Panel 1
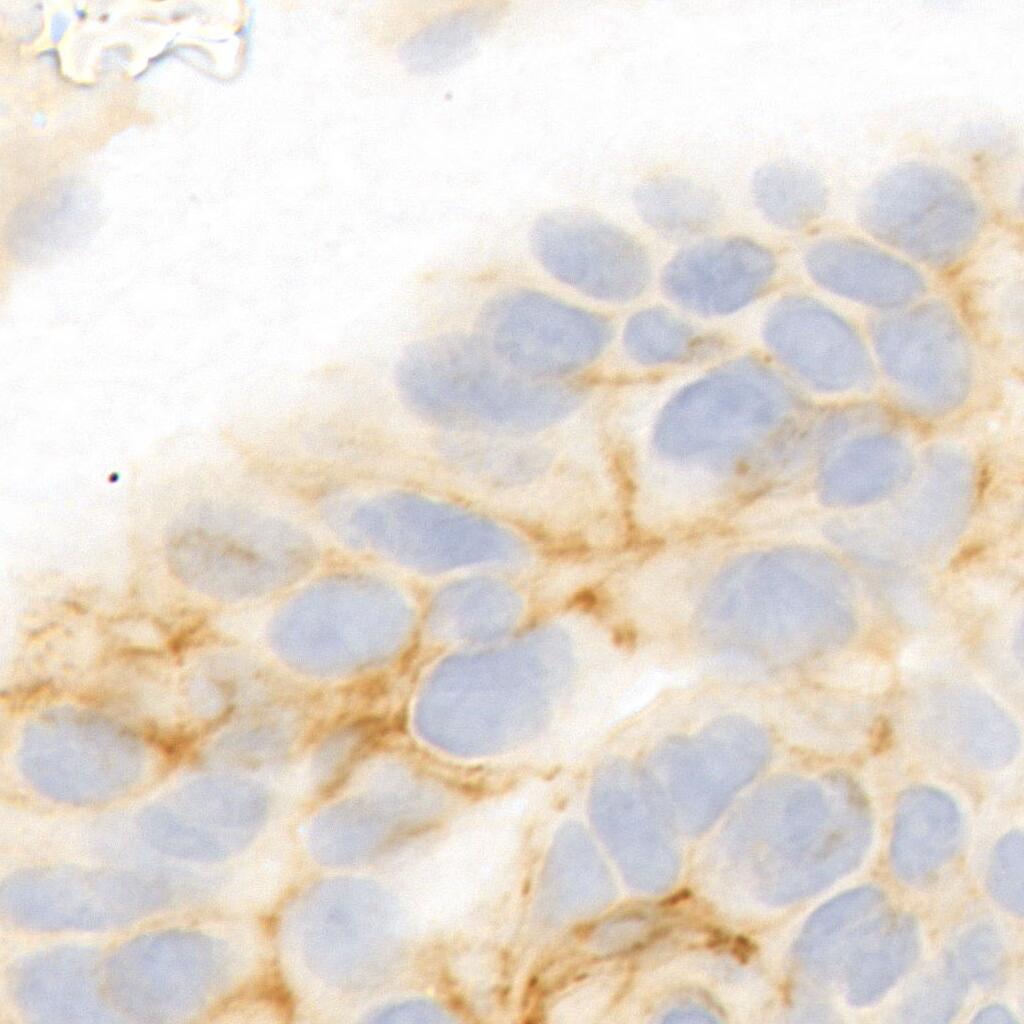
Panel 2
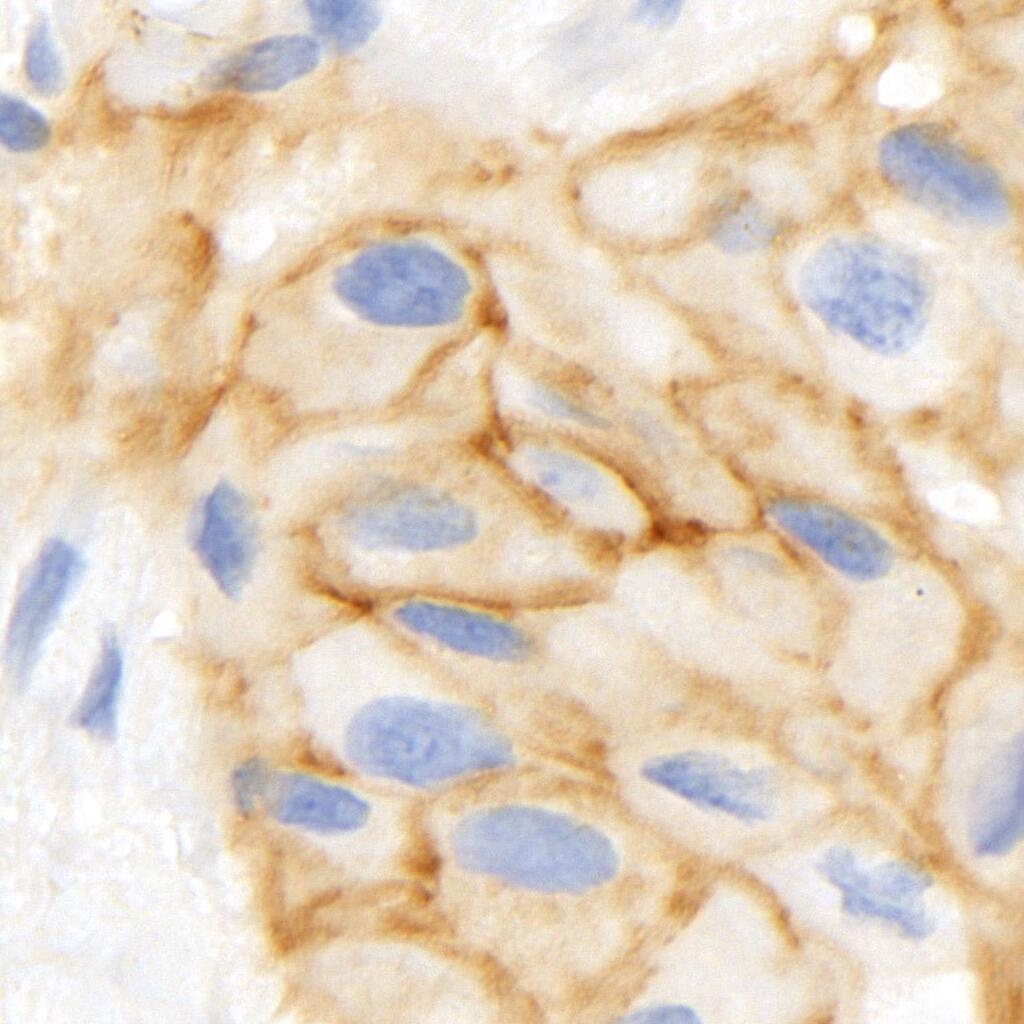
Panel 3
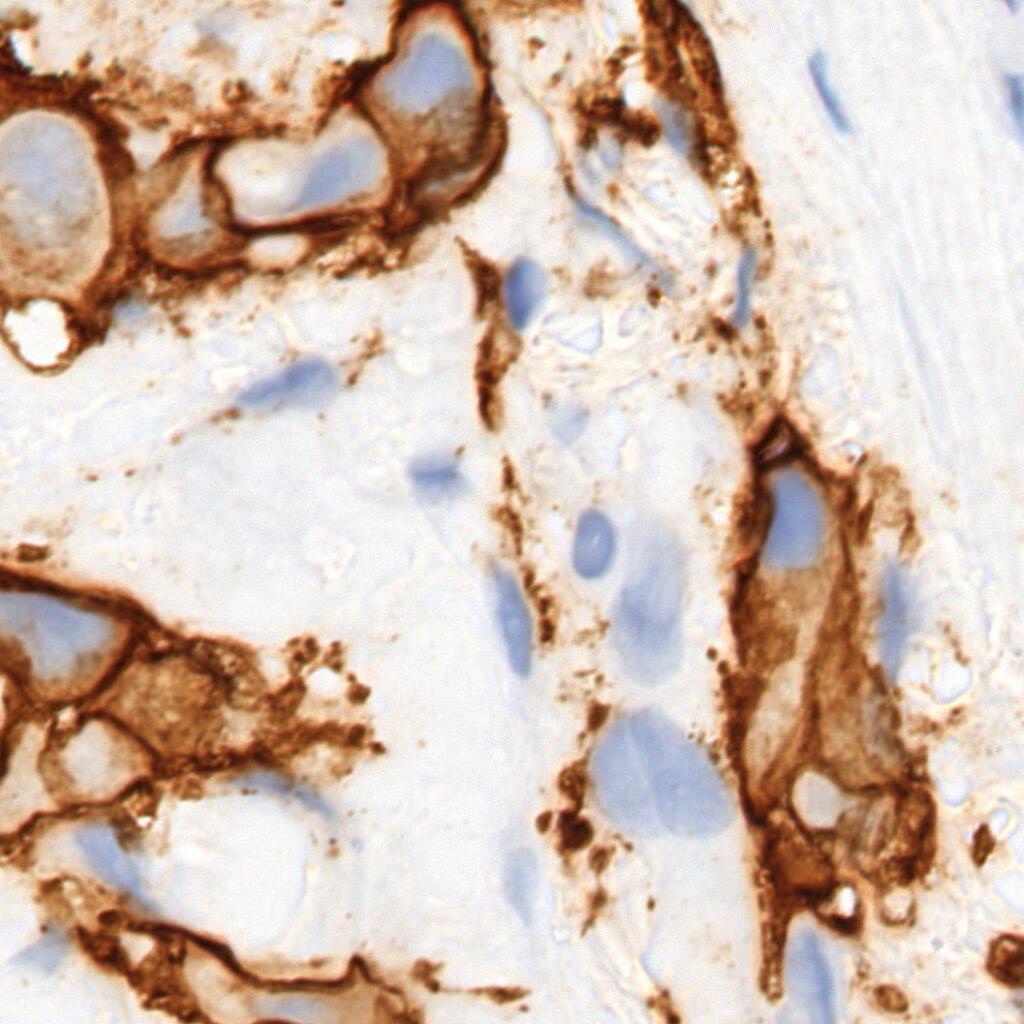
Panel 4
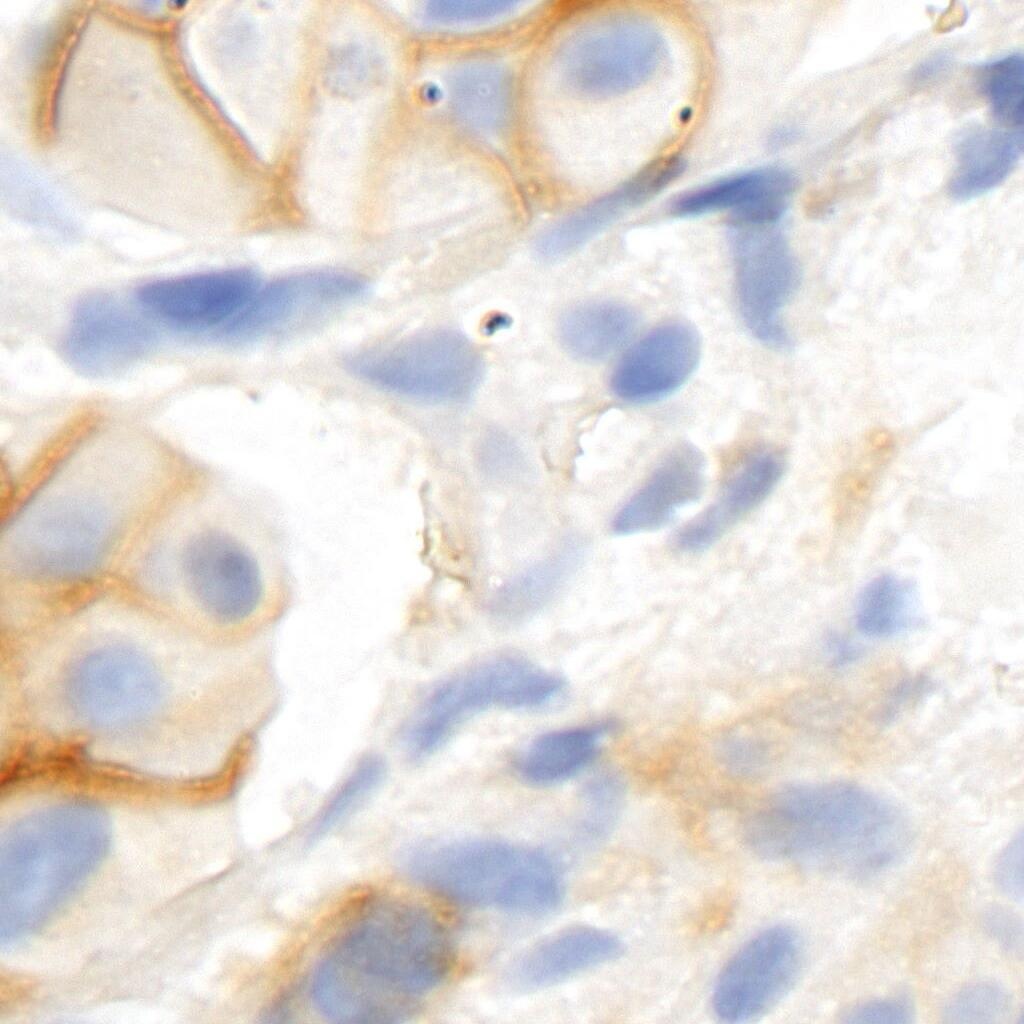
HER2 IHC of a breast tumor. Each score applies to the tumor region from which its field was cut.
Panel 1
The region is negative for HER2 by immunohistochemistry (score 1+).
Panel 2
The region scores 2+, a score defined as weak to moderate complete membrane staining in more than 10% of tumor cells. The result is equivocal.
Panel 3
Region's HER2 IHC score: 3+, positive. This score means strong, complete circumferential membrane staining in more than 10% of tumor cells.
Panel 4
HER2 score of the region: 2+, equivocal. This score means weak to moderate circumferential membrane staining in over 10% of tumor cells.